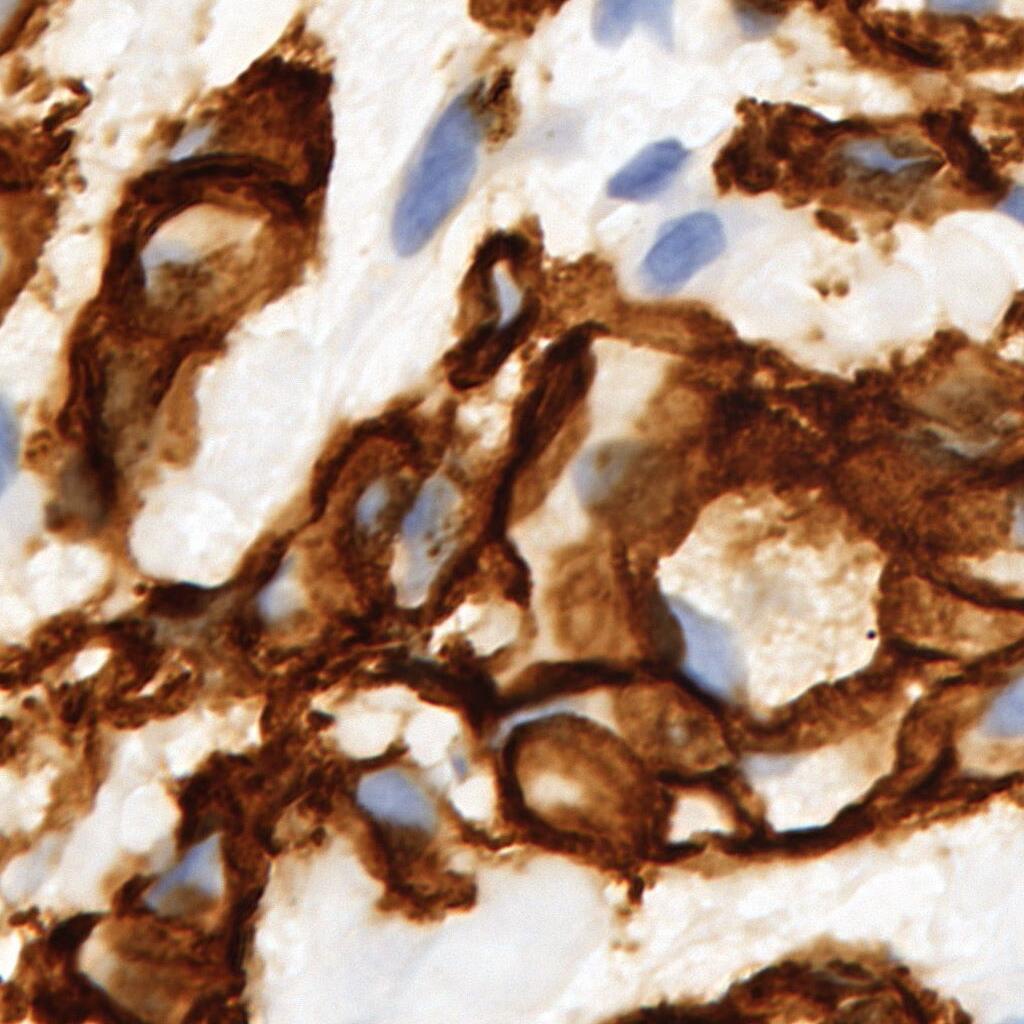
Breast cancer tissue stained for HER2.
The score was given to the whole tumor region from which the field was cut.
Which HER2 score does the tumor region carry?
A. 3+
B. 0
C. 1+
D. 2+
A. 3+